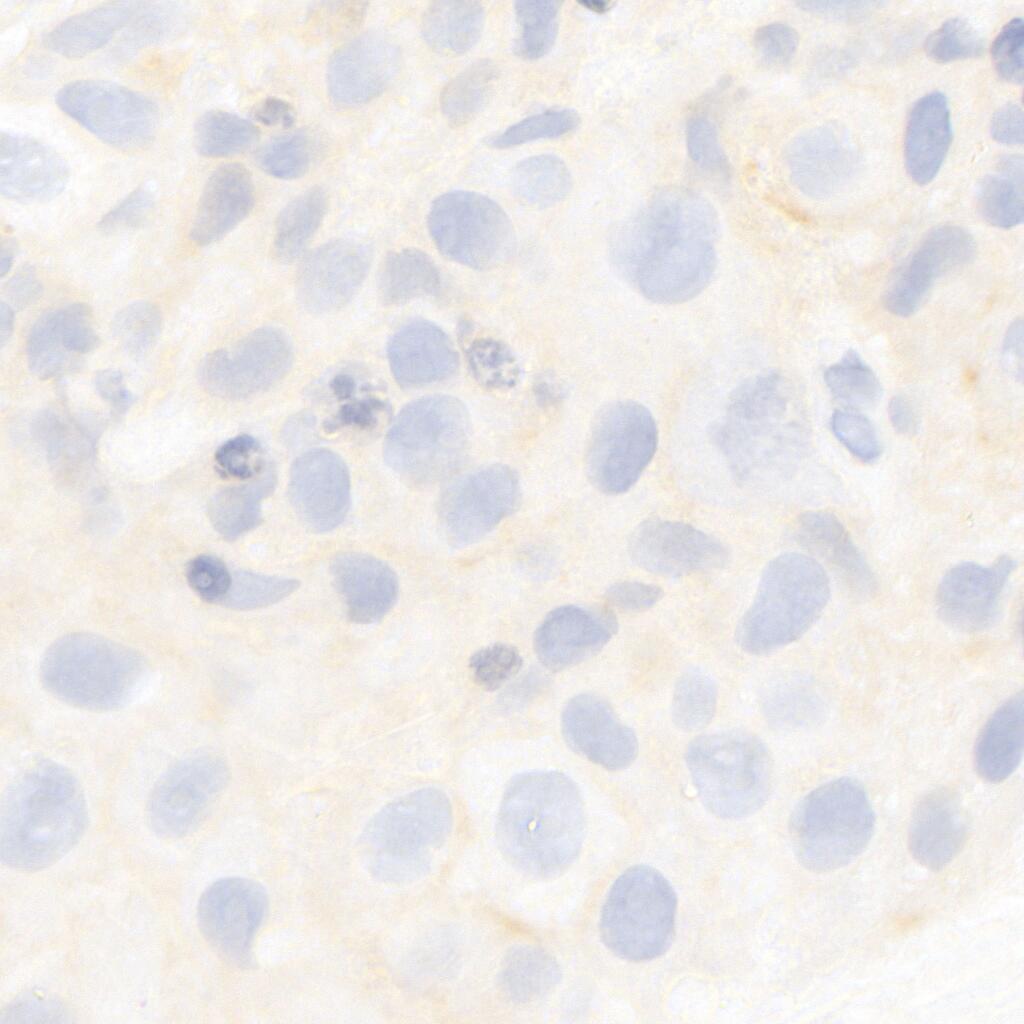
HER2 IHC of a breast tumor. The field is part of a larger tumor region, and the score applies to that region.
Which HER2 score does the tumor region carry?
HER2 score of the region: 0, negative.